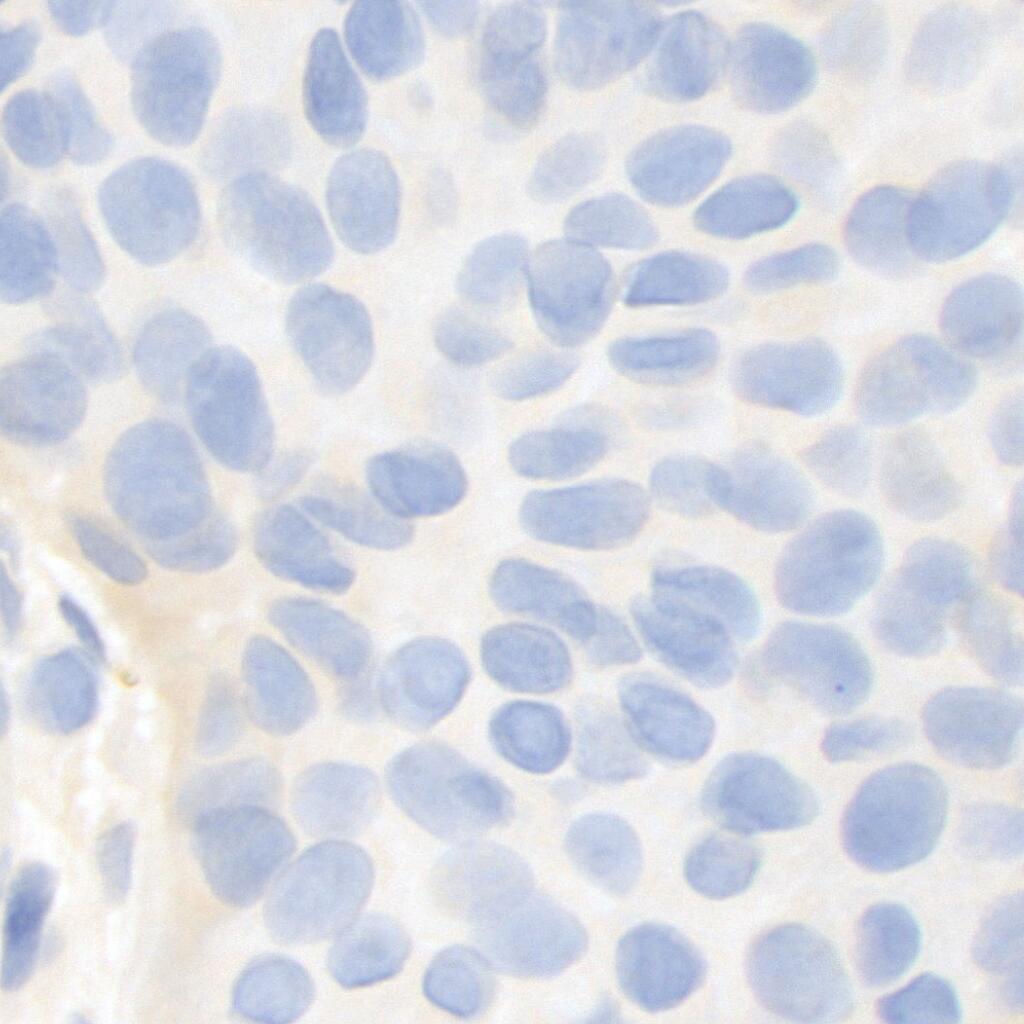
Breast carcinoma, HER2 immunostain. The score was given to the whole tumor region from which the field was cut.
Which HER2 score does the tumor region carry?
The region is negative for HER2 by immunohistochemistry (score 0).